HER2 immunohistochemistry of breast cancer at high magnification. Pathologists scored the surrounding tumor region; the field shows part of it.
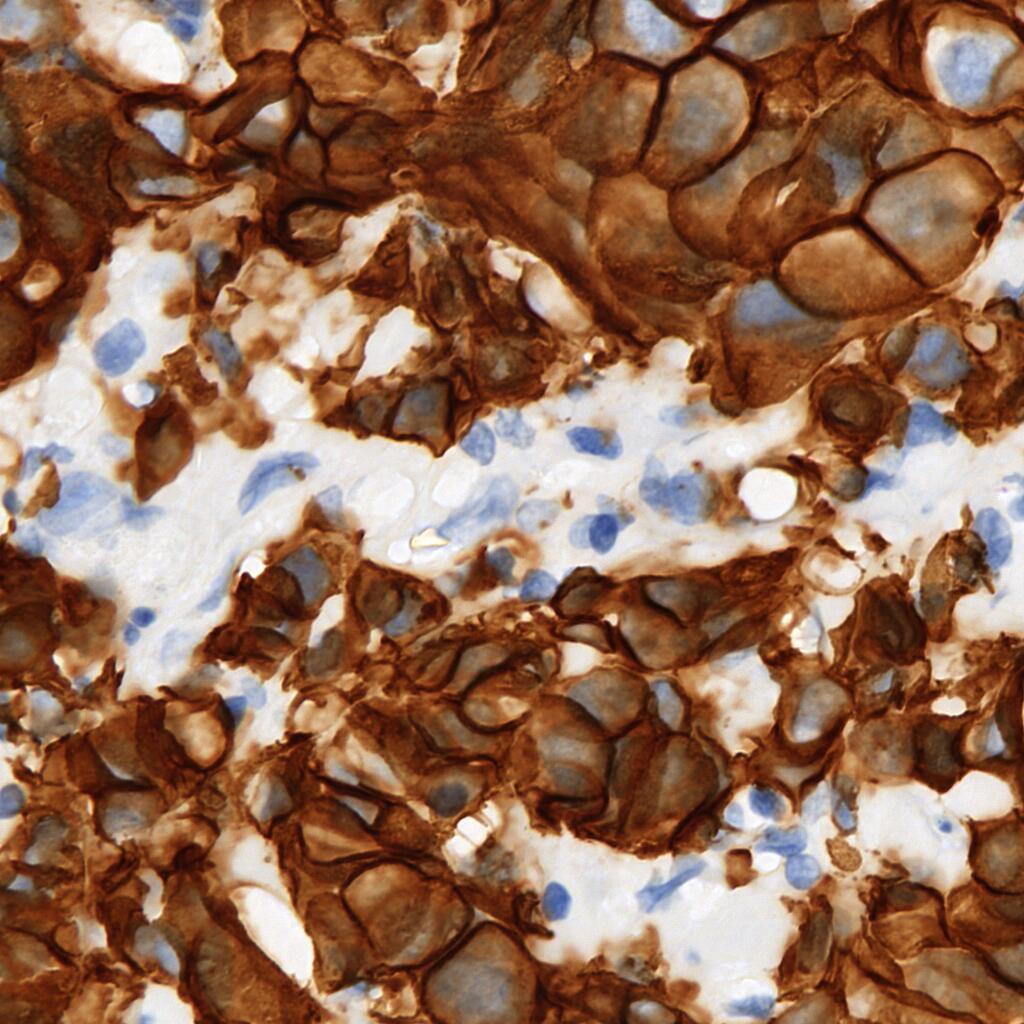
IHC score of the tumor region: 3+, positive. One field does not decide a patient's score, which is read over all tumor cells in the specimen.